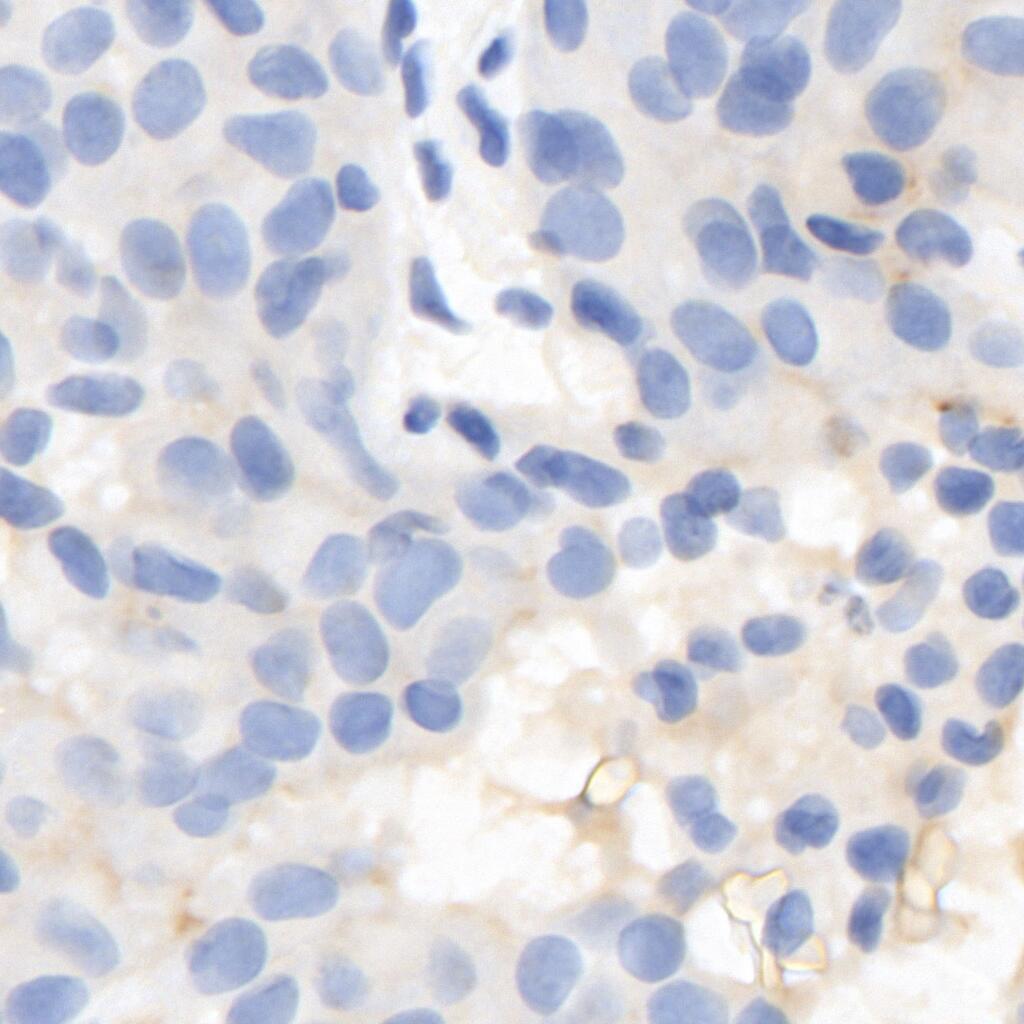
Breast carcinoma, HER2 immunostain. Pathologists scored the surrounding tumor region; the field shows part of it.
HER2 score of the region: 0
Interpretation: negative